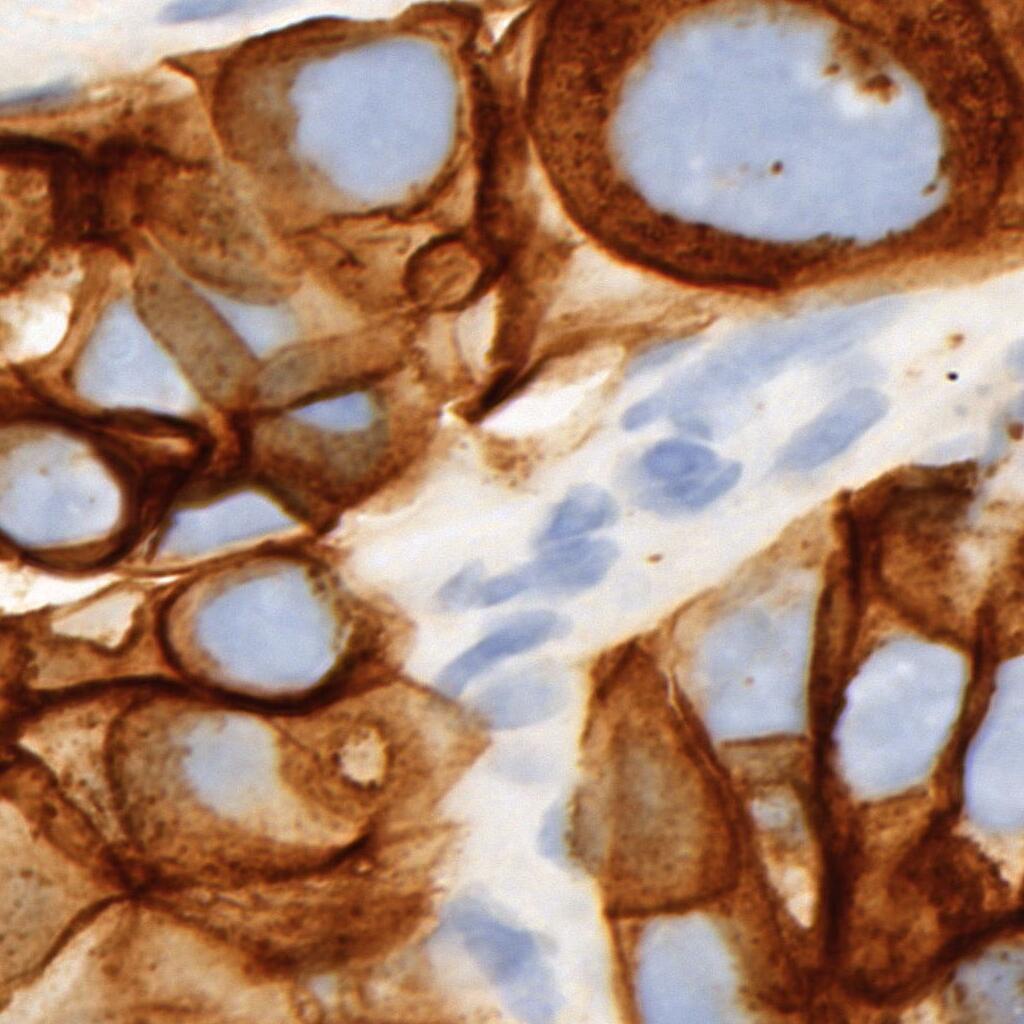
Immunostain for HER2 (ERBB2) on breast carcinoma, high-power view.
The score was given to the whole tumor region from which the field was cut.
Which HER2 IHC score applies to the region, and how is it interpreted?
Region's HER2 IHC score: 3+, positive.